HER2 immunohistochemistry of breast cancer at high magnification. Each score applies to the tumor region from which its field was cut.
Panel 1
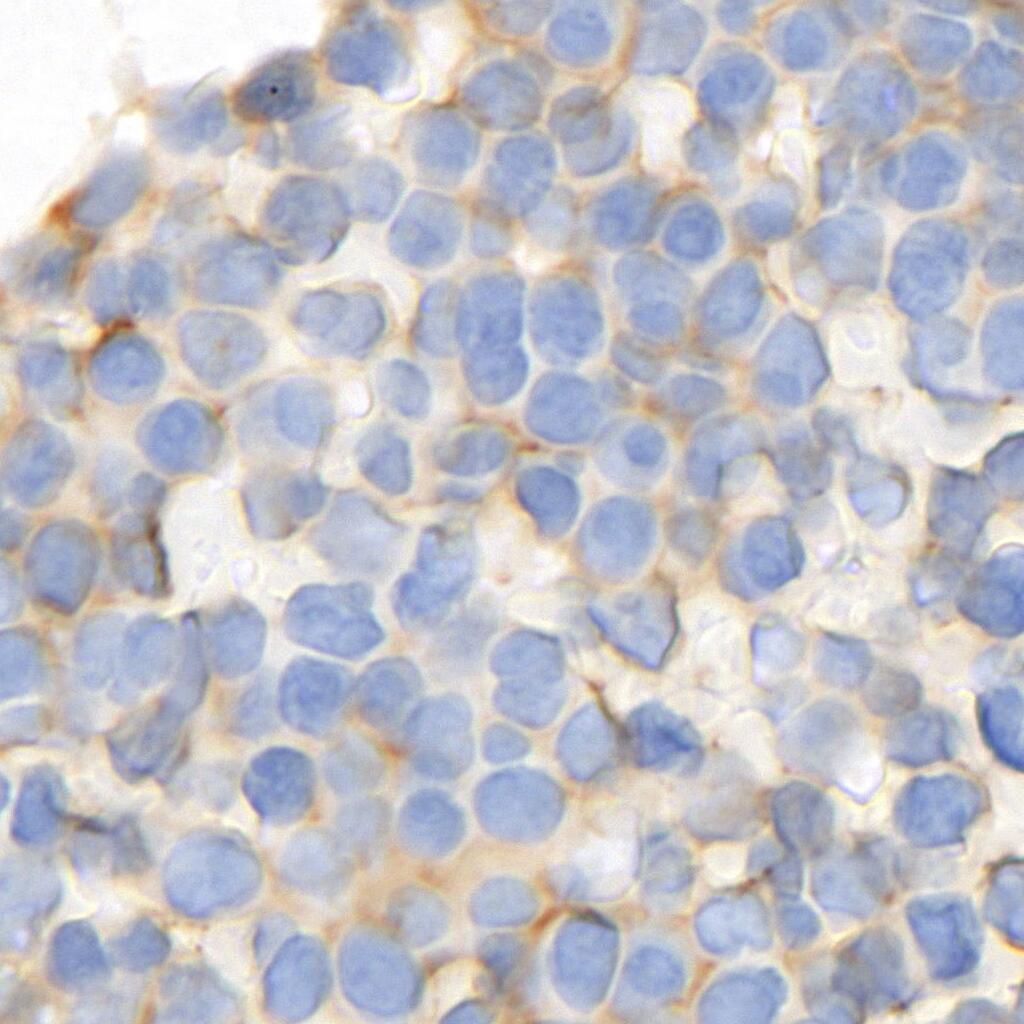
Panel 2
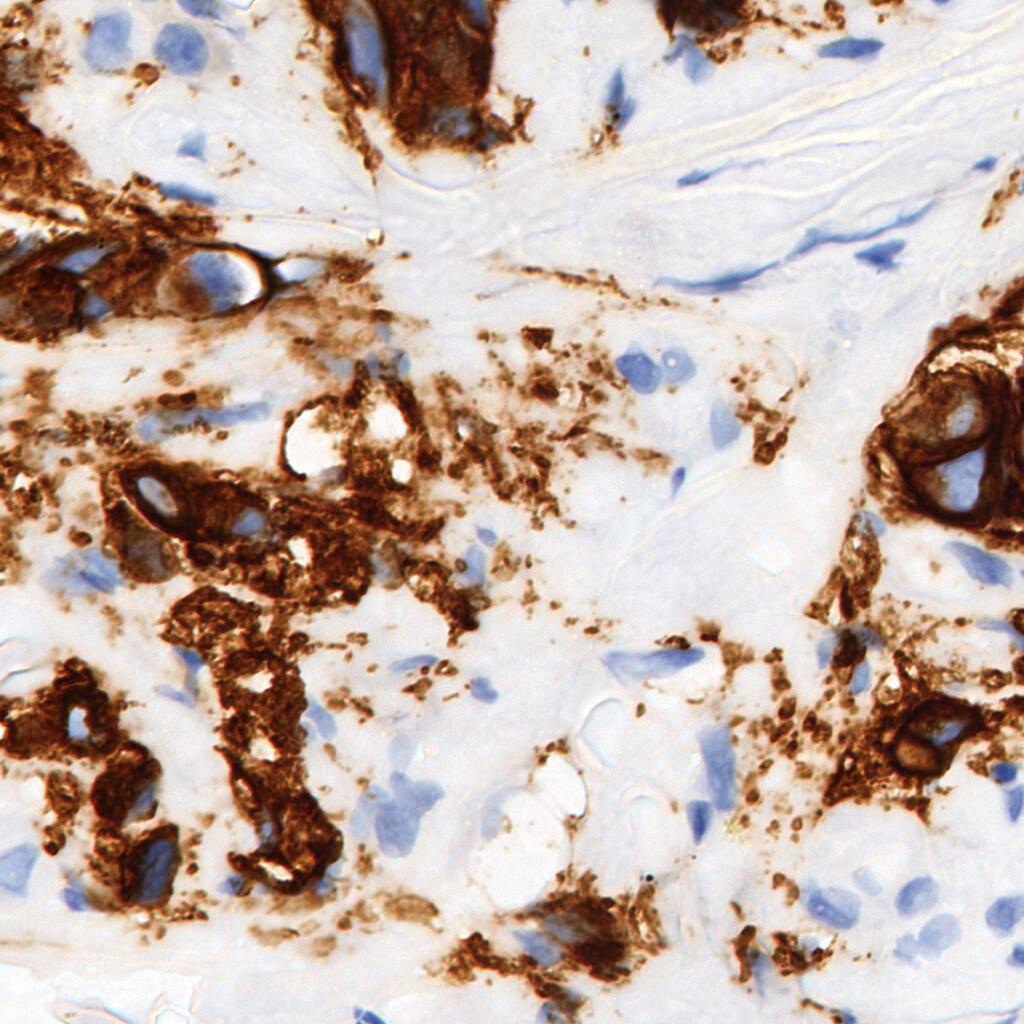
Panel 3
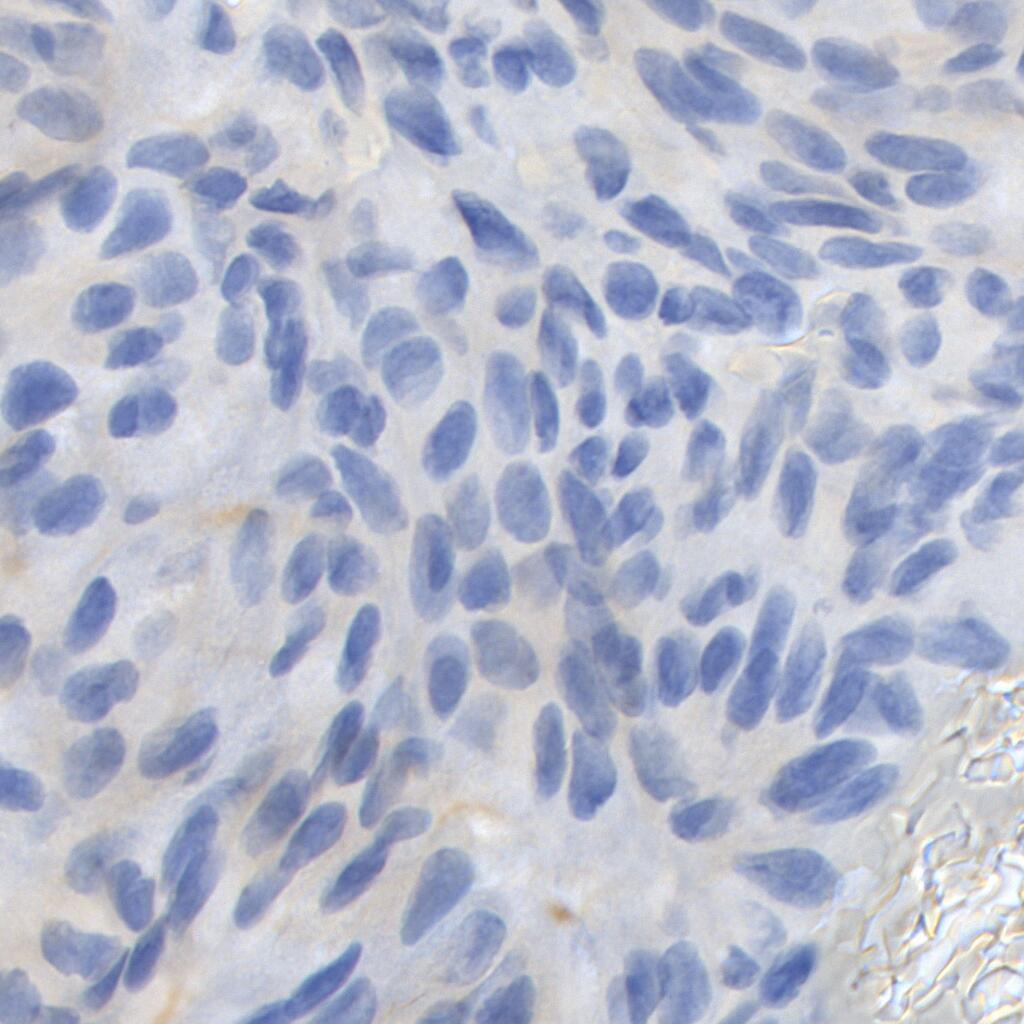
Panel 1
The region is negative for HER2 by immunohistochemistry (score 1+).
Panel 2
The region scores 3+, which is positive.
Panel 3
The region is negative for HER2 by immunohistochemistry (score 0).